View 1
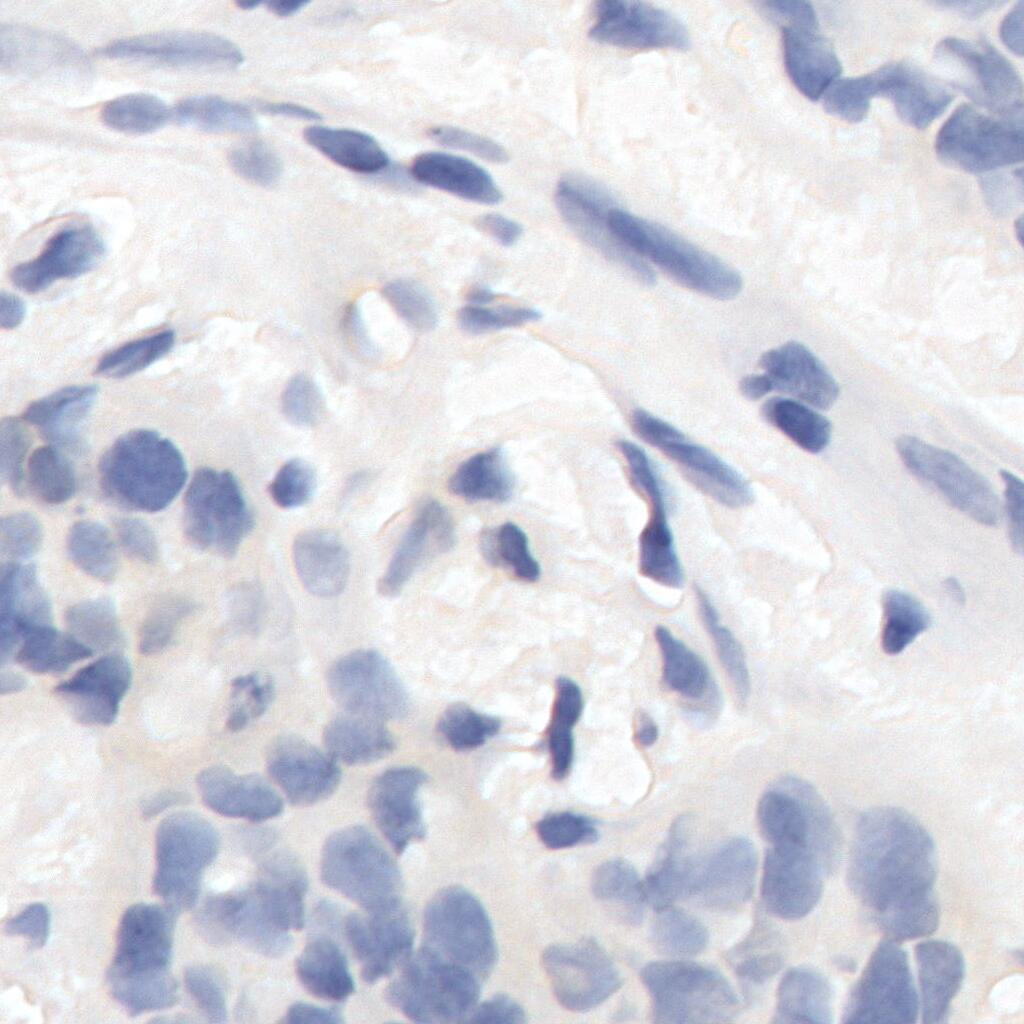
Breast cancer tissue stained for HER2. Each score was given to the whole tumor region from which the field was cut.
IHC score of the tumor region: 0
Interpretation: negative
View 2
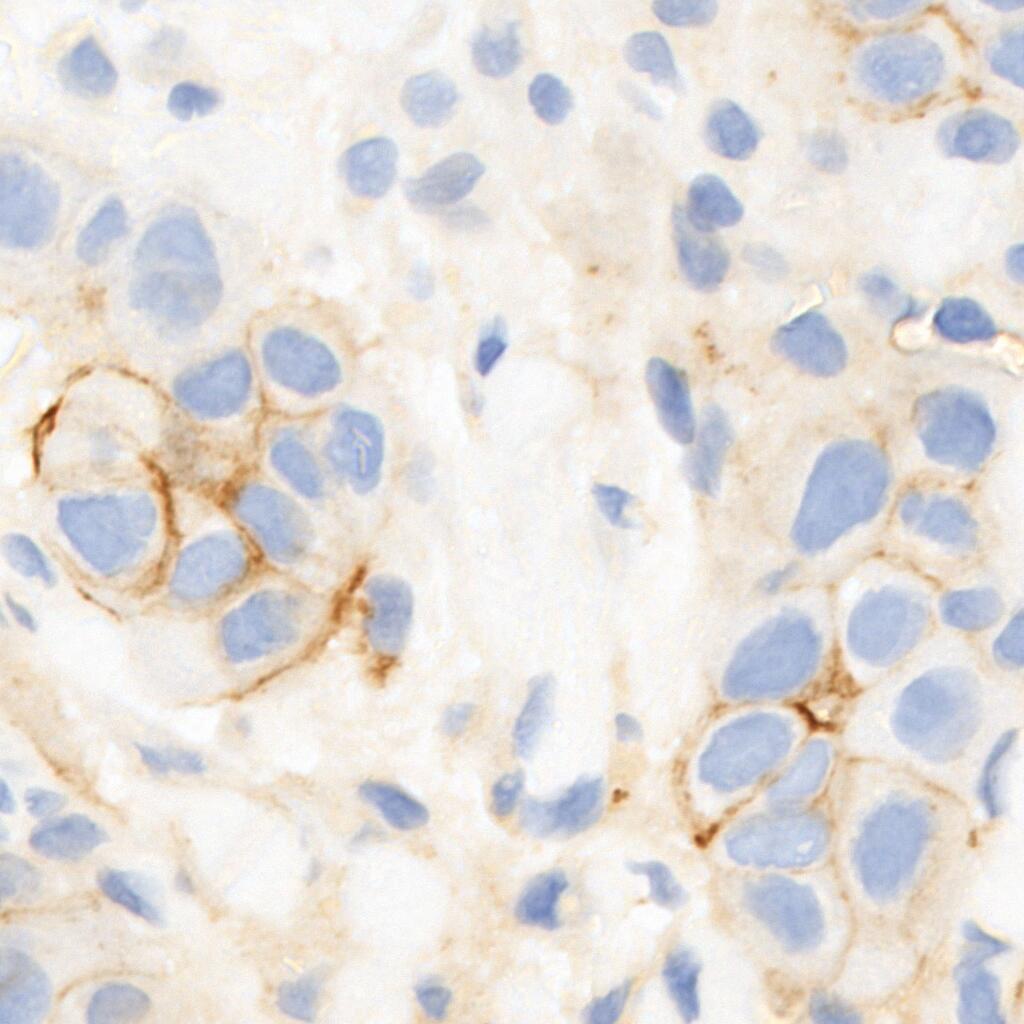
HER2 score of the region: 1+
Interpretation: negative
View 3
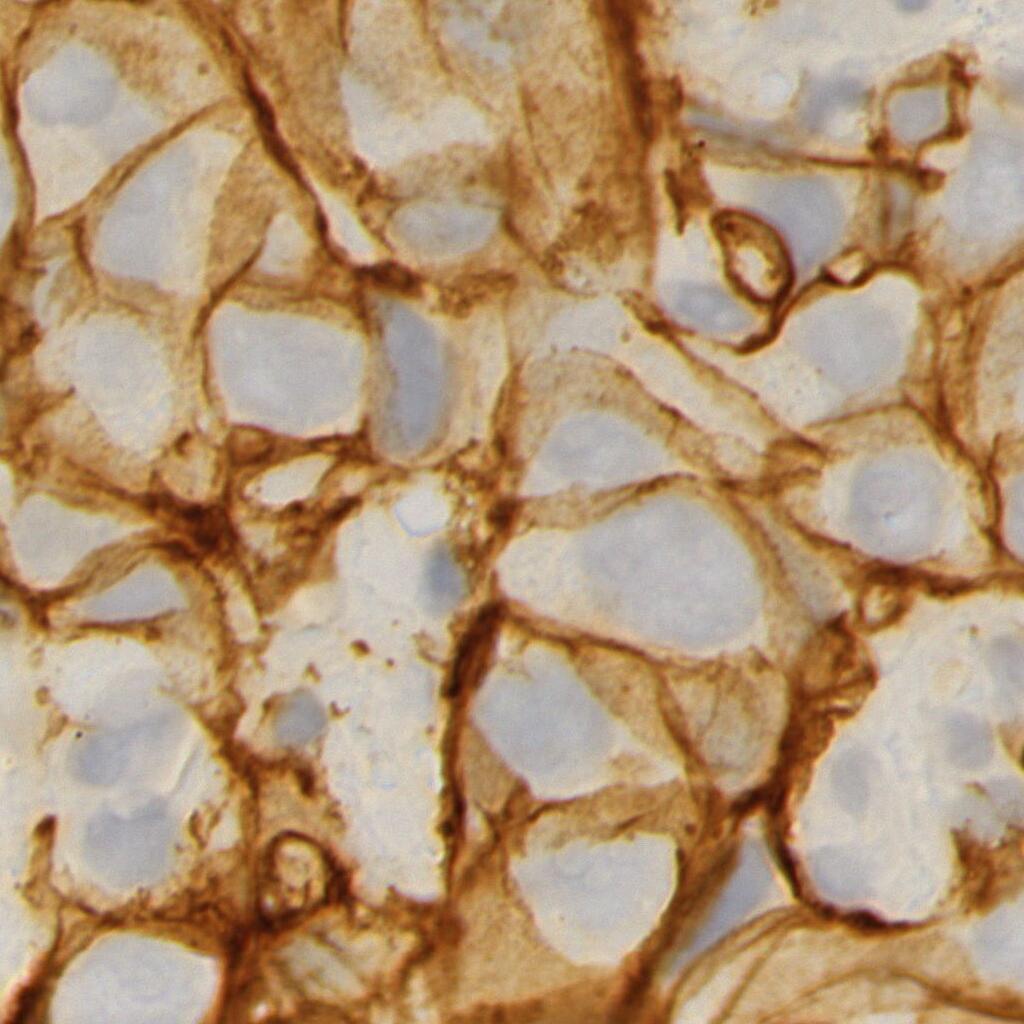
IHC score of the tumor region: 3+
Interpretation: positive
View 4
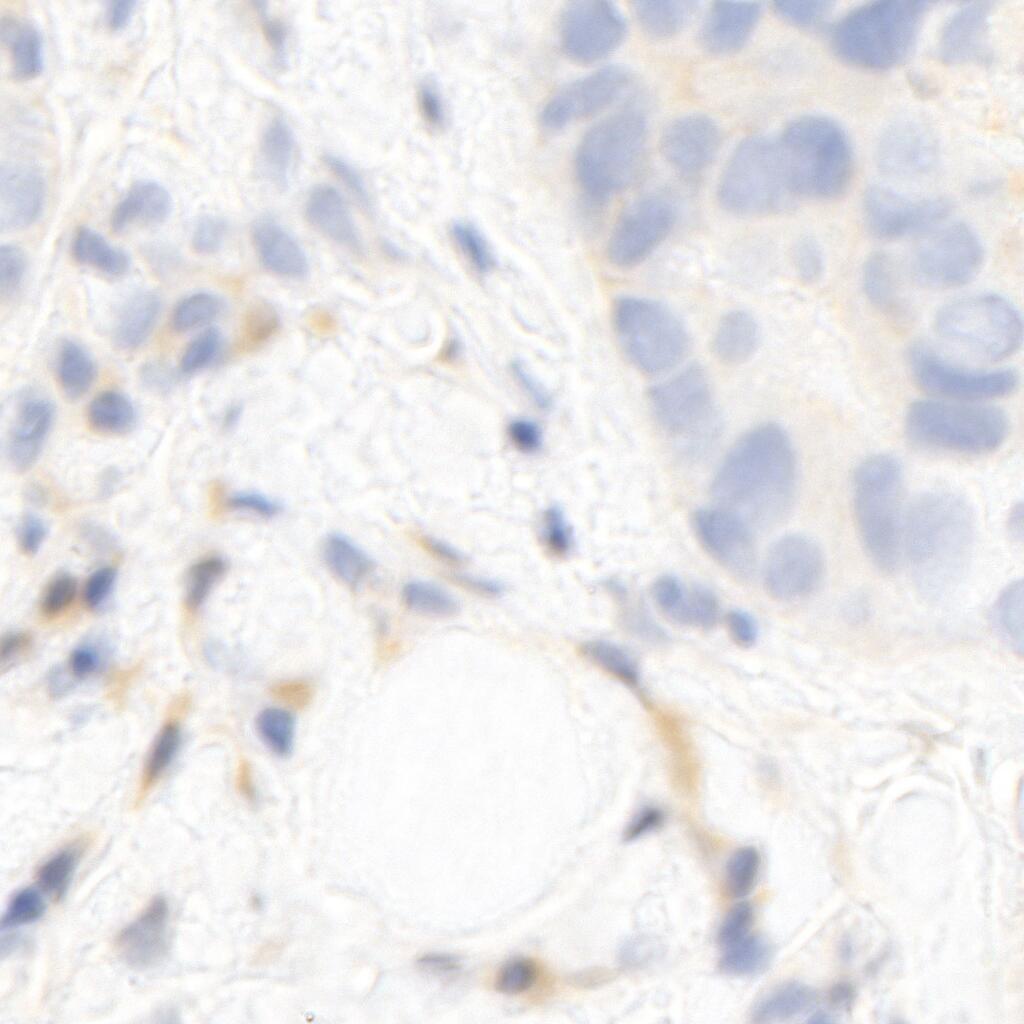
Region's HER2 IHC score: 0
Interpretation: negative